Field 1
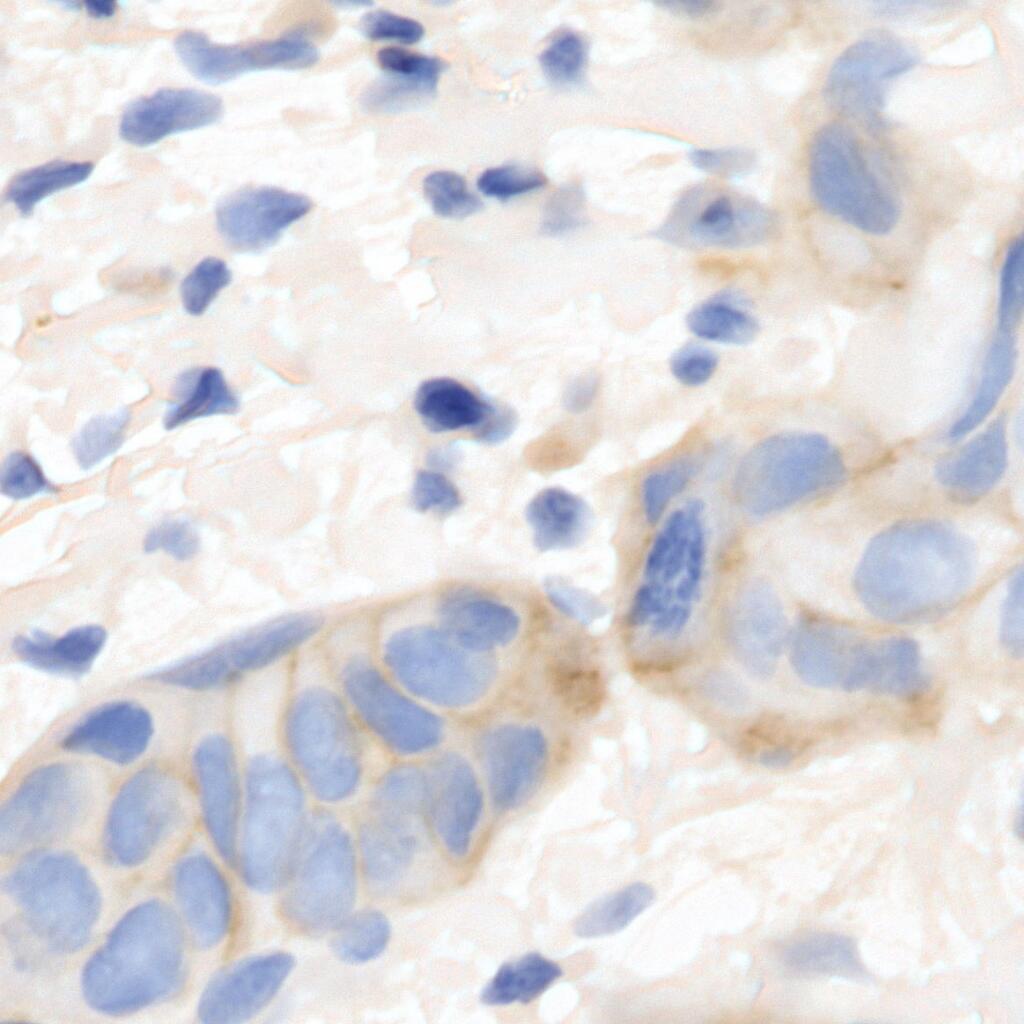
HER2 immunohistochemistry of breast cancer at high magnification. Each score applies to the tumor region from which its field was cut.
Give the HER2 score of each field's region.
The region scores 1+, a score defined as faint or weak, incomplete membrane staining. The result is negative.
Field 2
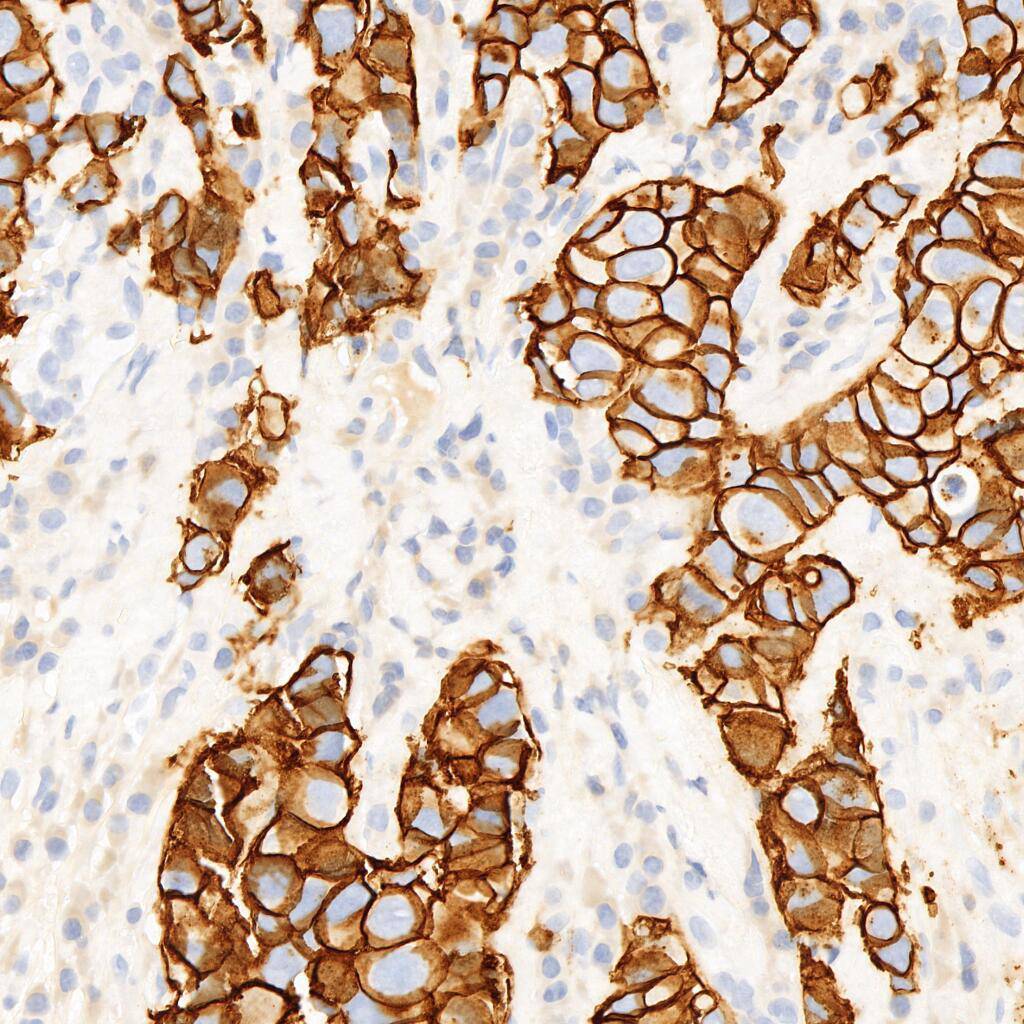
The region scores 3+, a score defined as strong, complete circumferential membrane staining in more than 10% of tumor cells. The result is positive.